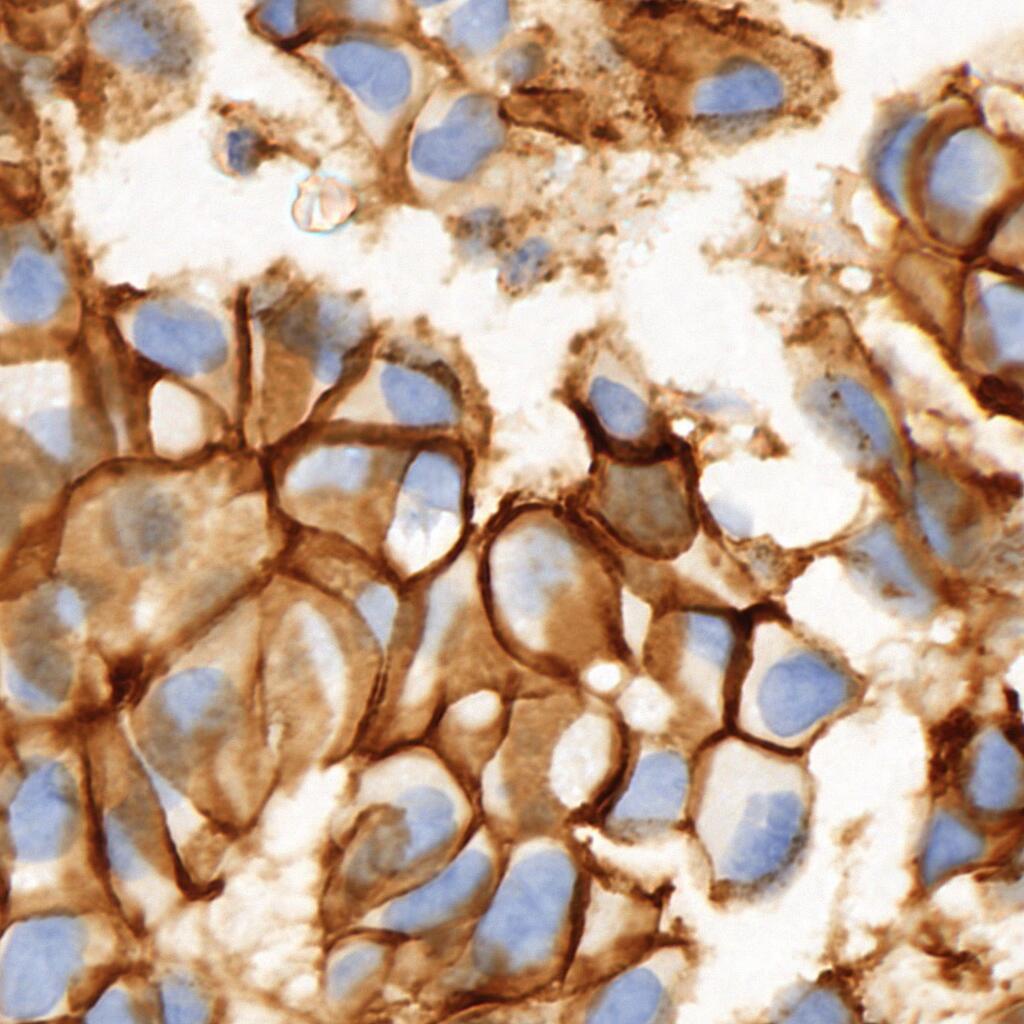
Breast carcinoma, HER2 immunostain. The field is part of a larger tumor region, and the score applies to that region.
{"region_her2_ihc_score": "3+", "interpretation": "positive"}